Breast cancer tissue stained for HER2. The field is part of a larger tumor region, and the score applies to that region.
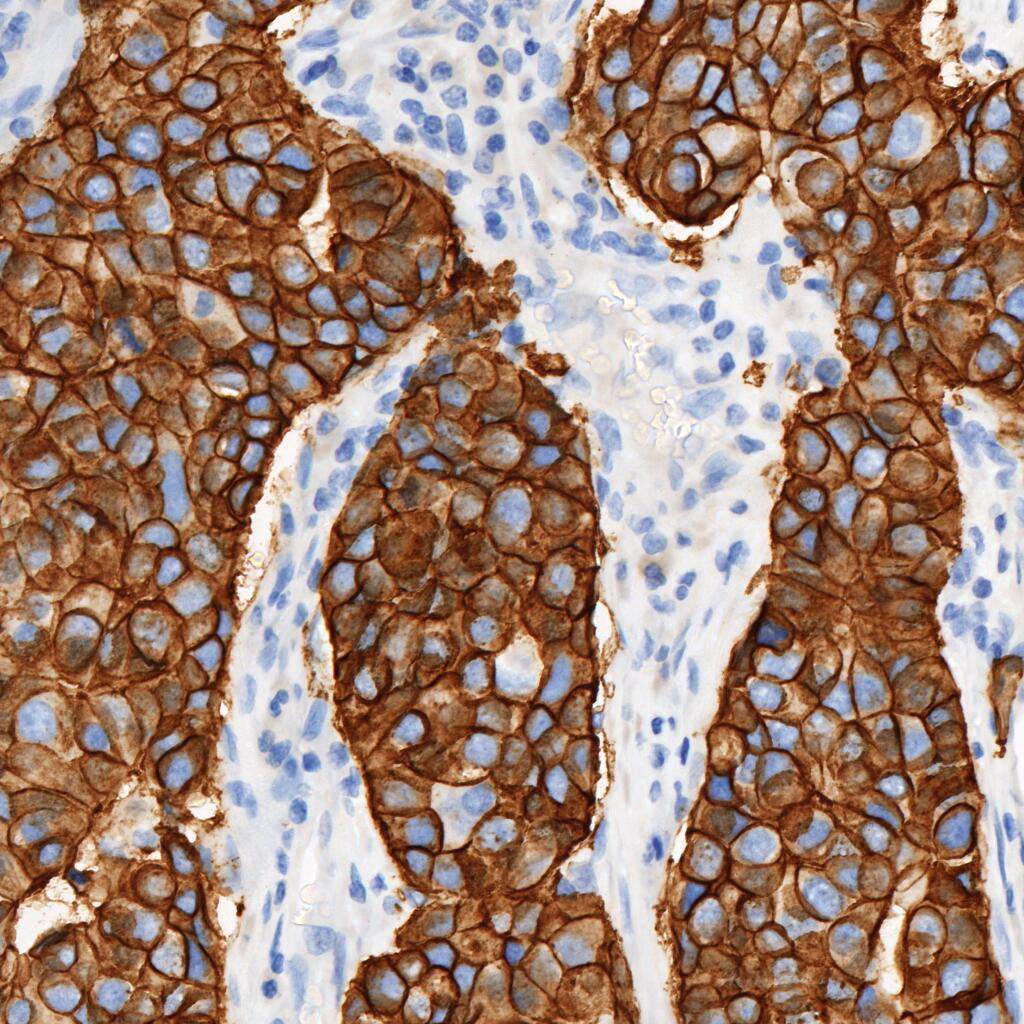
The region is positive for HER2 by immunohistochemistry (score 3+).